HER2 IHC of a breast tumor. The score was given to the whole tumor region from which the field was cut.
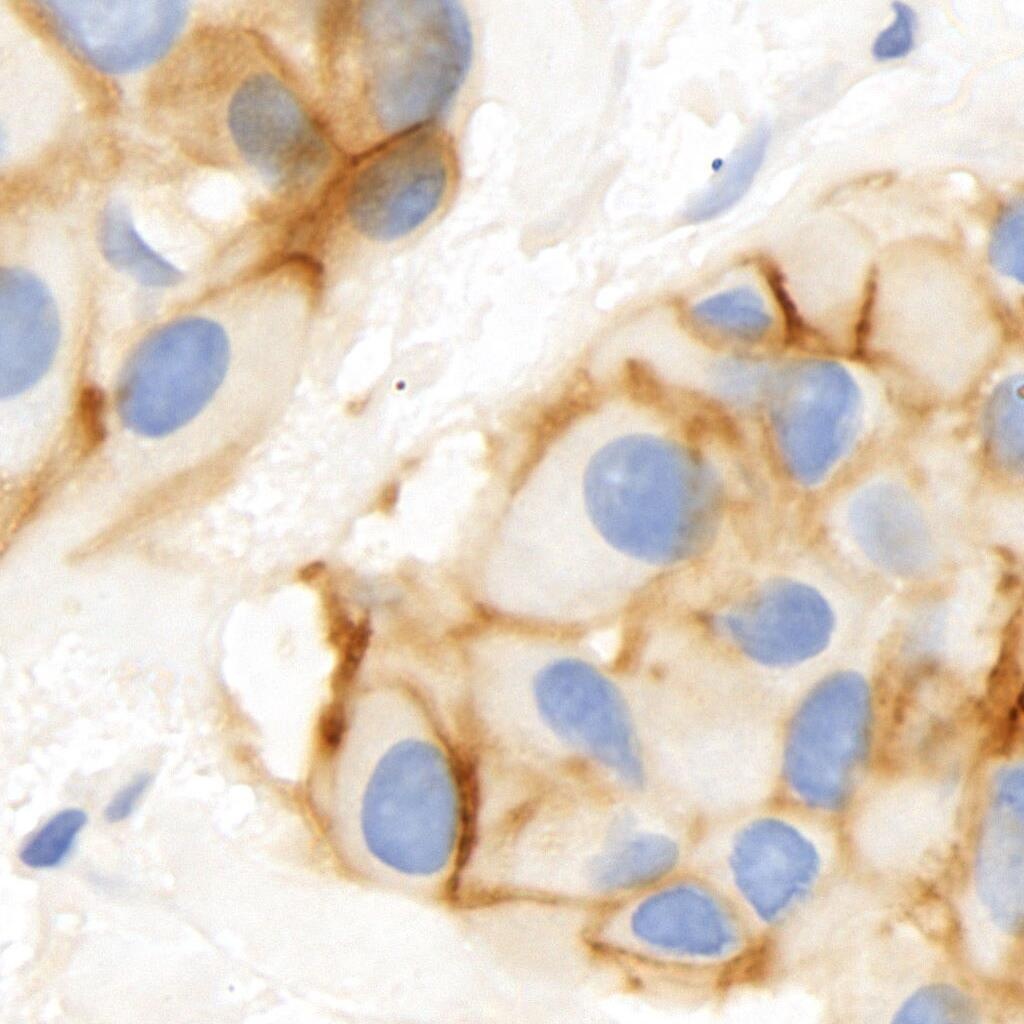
IHC score of the tumor region: 2+, equivocal. This score means weak to moderate circumferential membrane staining in over 10% of tumor cells.